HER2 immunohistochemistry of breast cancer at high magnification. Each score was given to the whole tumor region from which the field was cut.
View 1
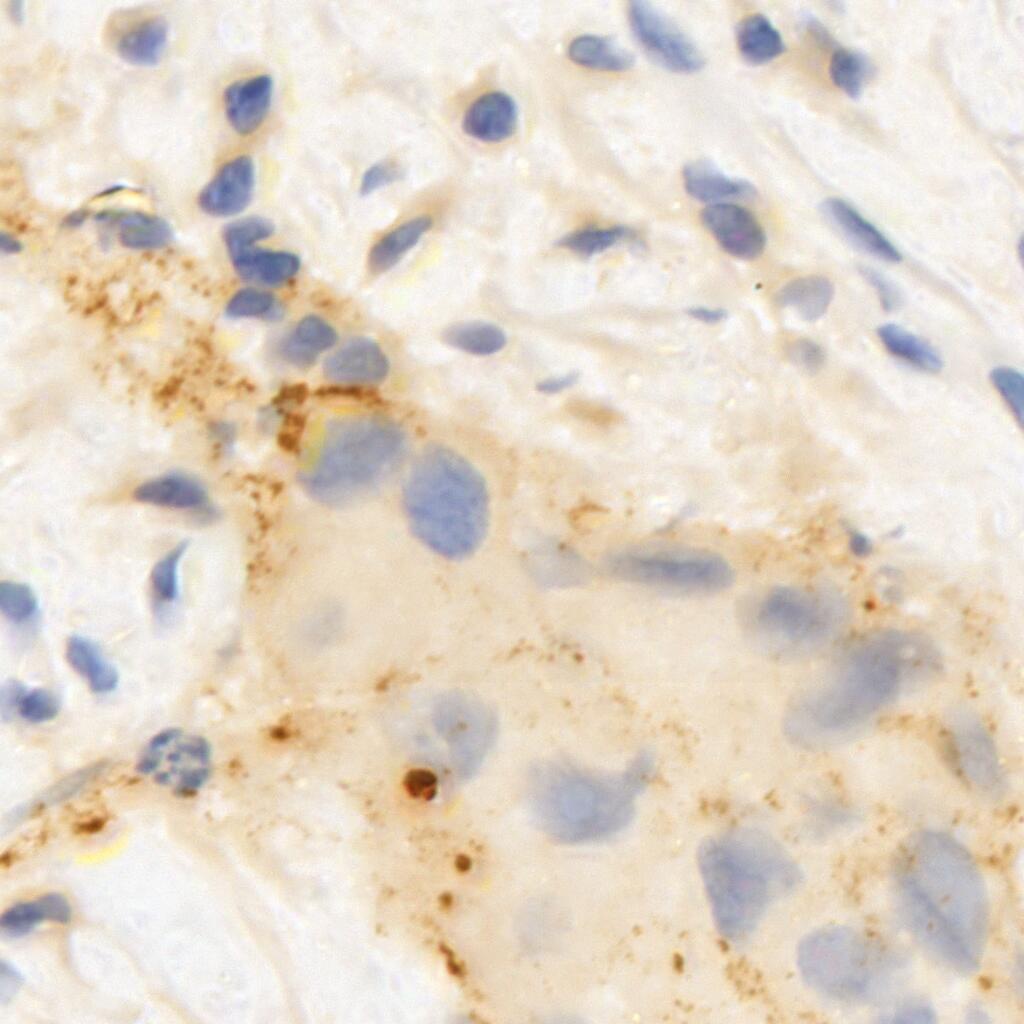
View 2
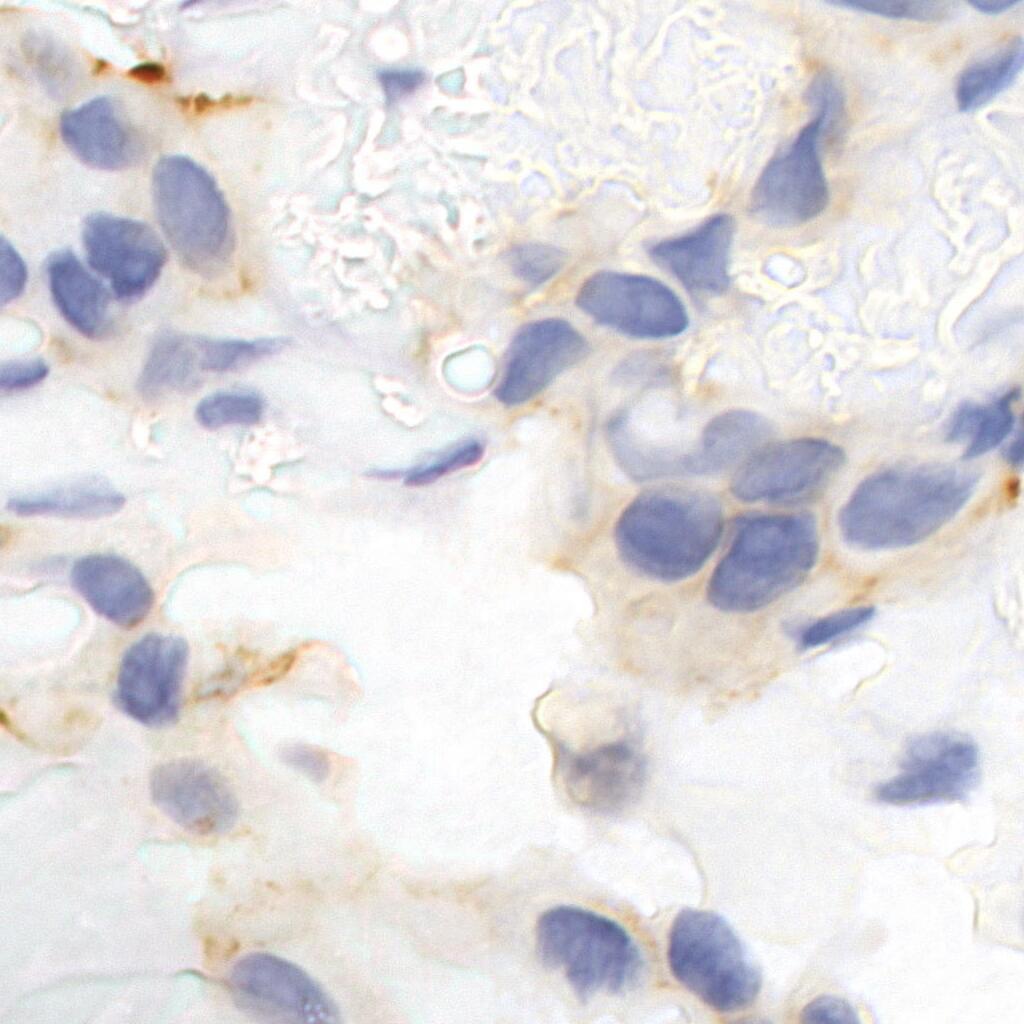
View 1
{"region_her2_ihc_score": "1+", "interpretation": "negative"}
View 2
{"region_her2_score": "1+", "interpretation": "negative"}